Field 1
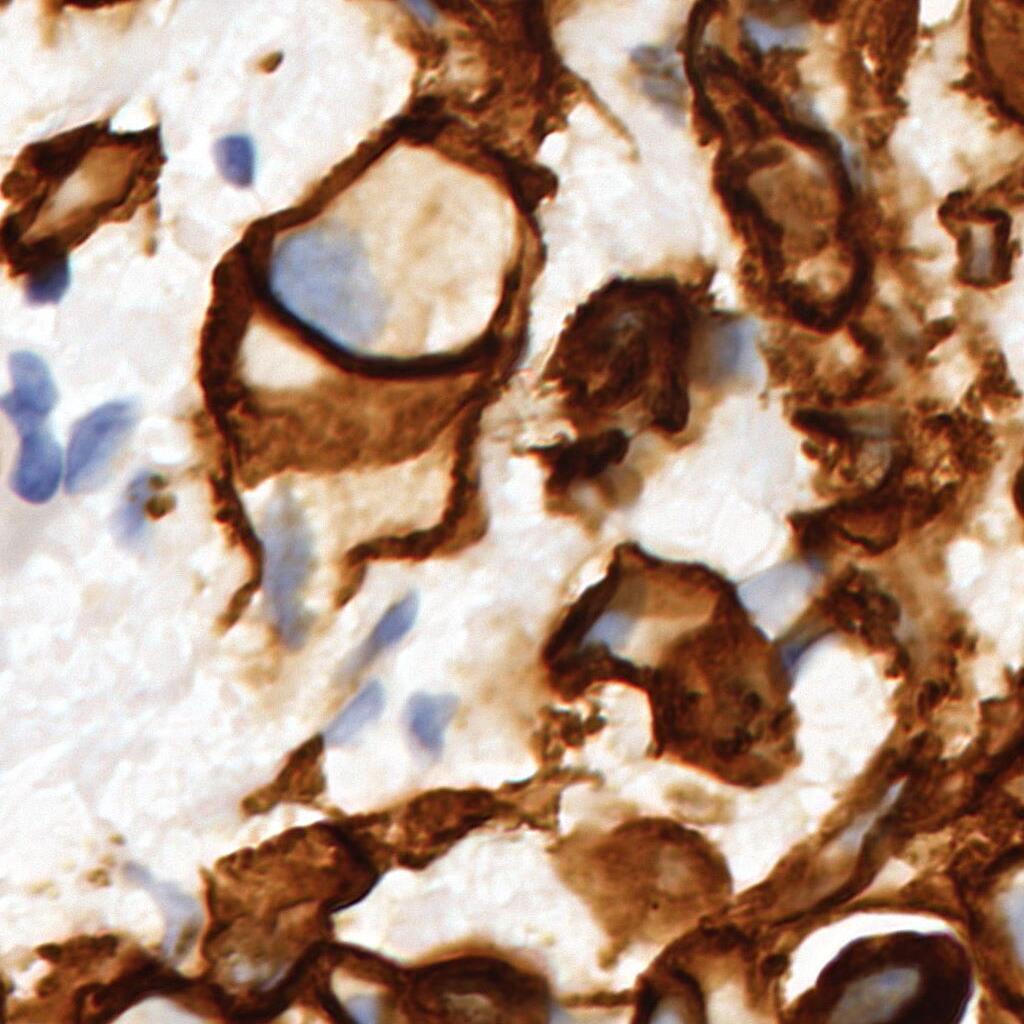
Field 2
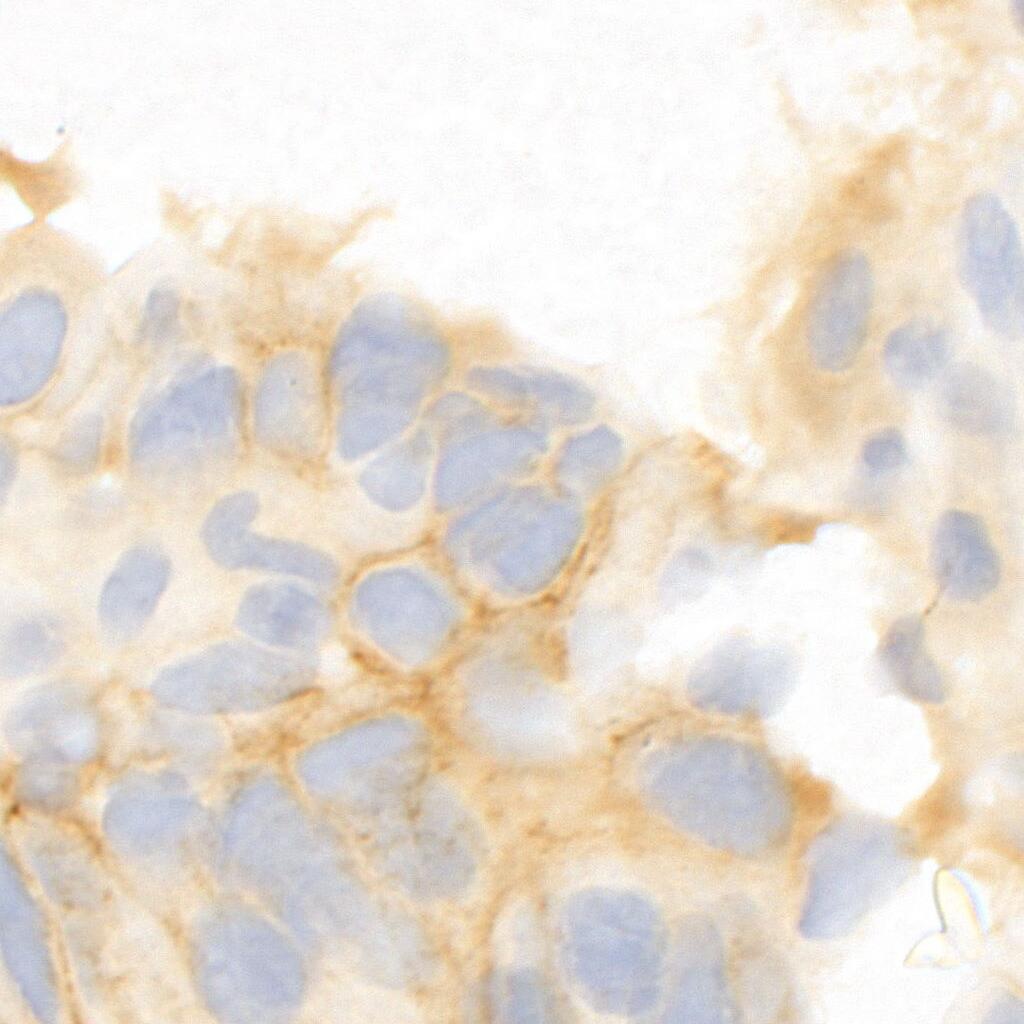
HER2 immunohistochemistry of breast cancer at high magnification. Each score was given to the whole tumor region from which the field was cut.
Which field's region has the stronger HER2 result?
The region of Field 1 (3+) scores higher than the region of Field 2 (1+).
Field 1: positive.
Field 2: negative.